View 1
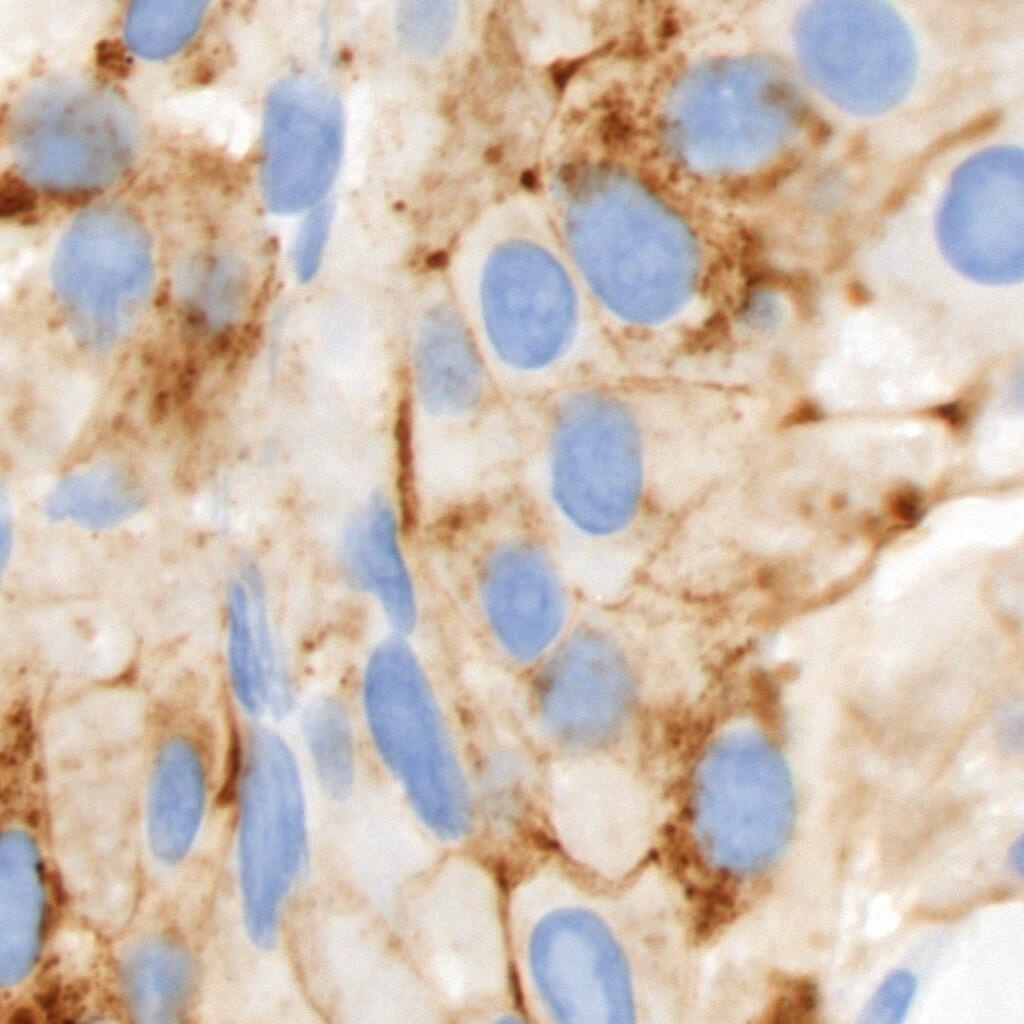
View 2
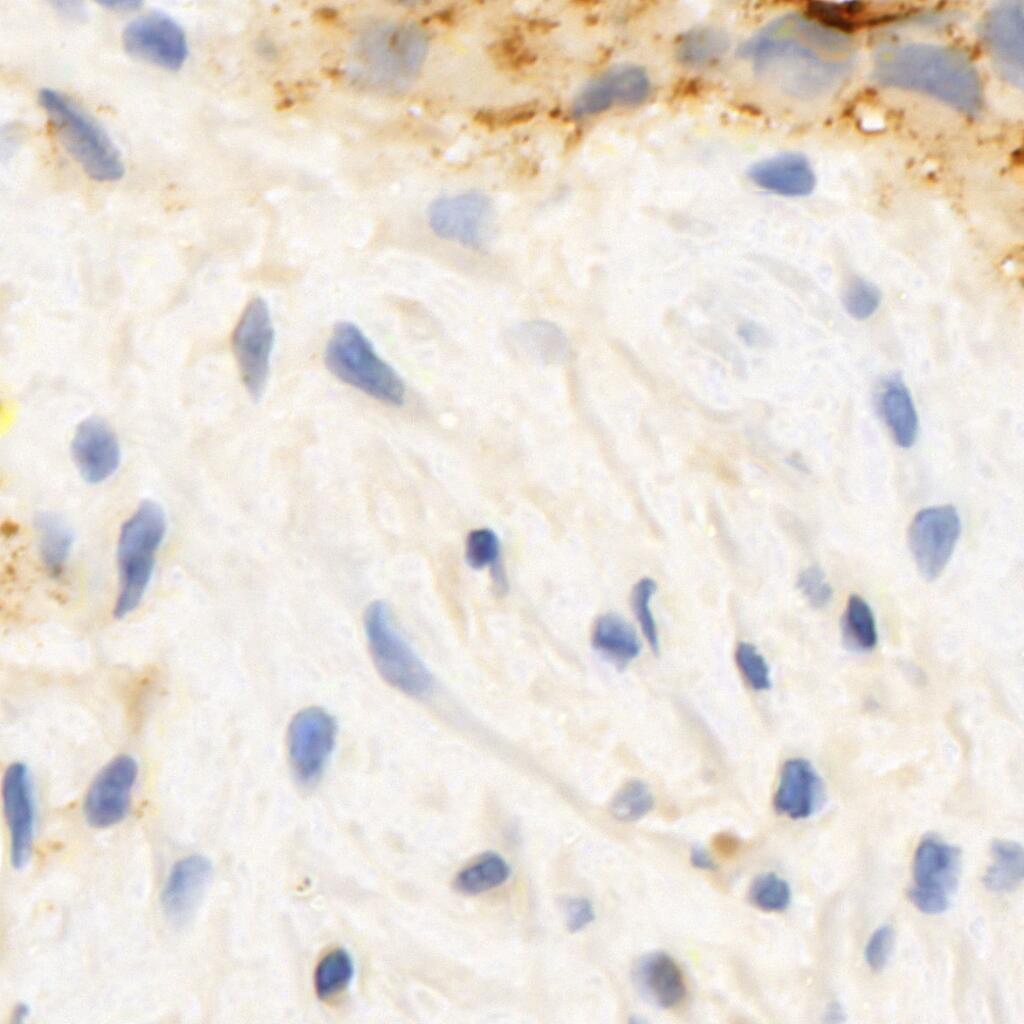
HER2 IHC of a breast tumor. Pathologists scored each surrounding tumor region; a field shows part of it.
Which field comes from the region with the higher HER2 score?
The region of View 1 (2+) scores higher than the region of View 2 (1+).
View 1: equivocal.
View 2: negative.